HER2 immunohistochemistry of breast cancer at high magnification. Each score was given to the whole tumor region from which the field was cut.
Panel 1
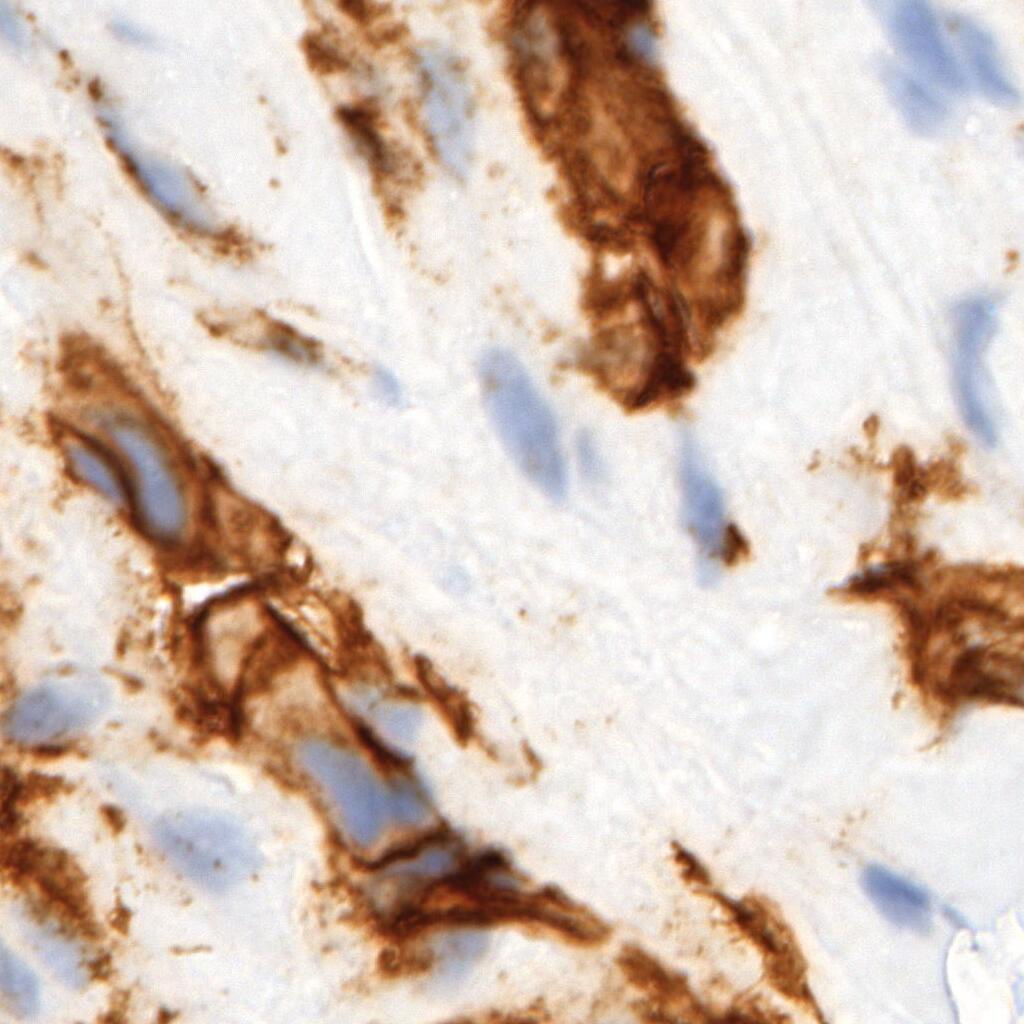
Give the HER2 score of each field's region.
The region is positive for HER2 by immunohistochemistry (score 3+).
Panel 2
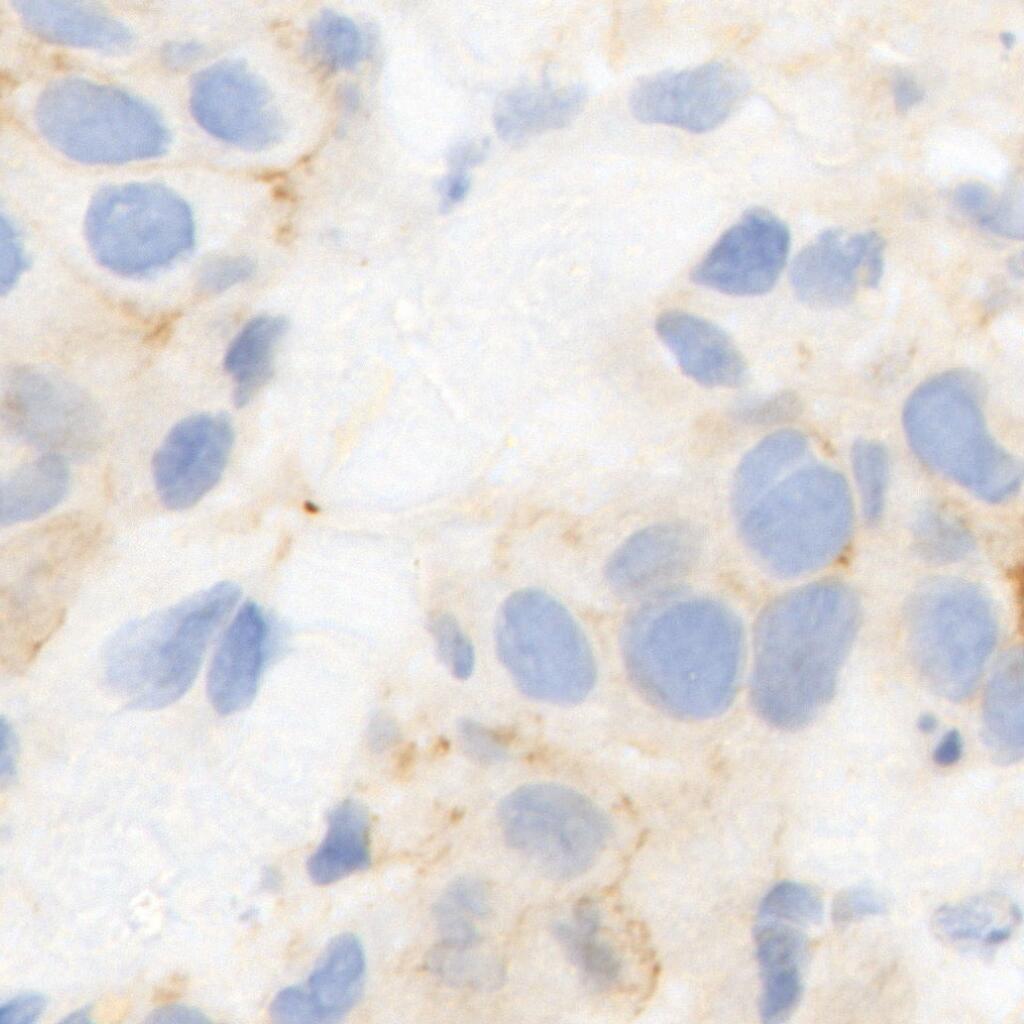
HER2 score of the region: 1+, negative. This score means faint or weak, incomplete membrane staining.
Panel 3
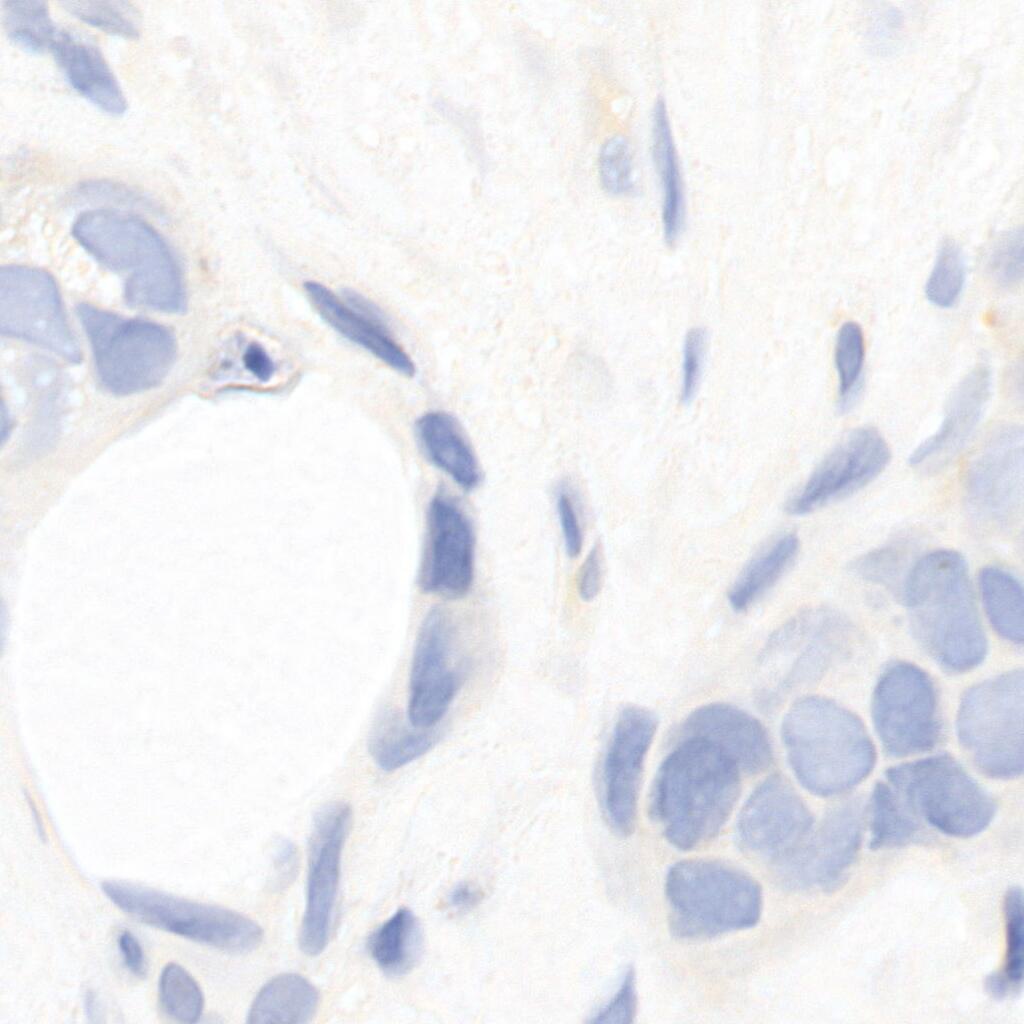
The region scores 0, which is negative.